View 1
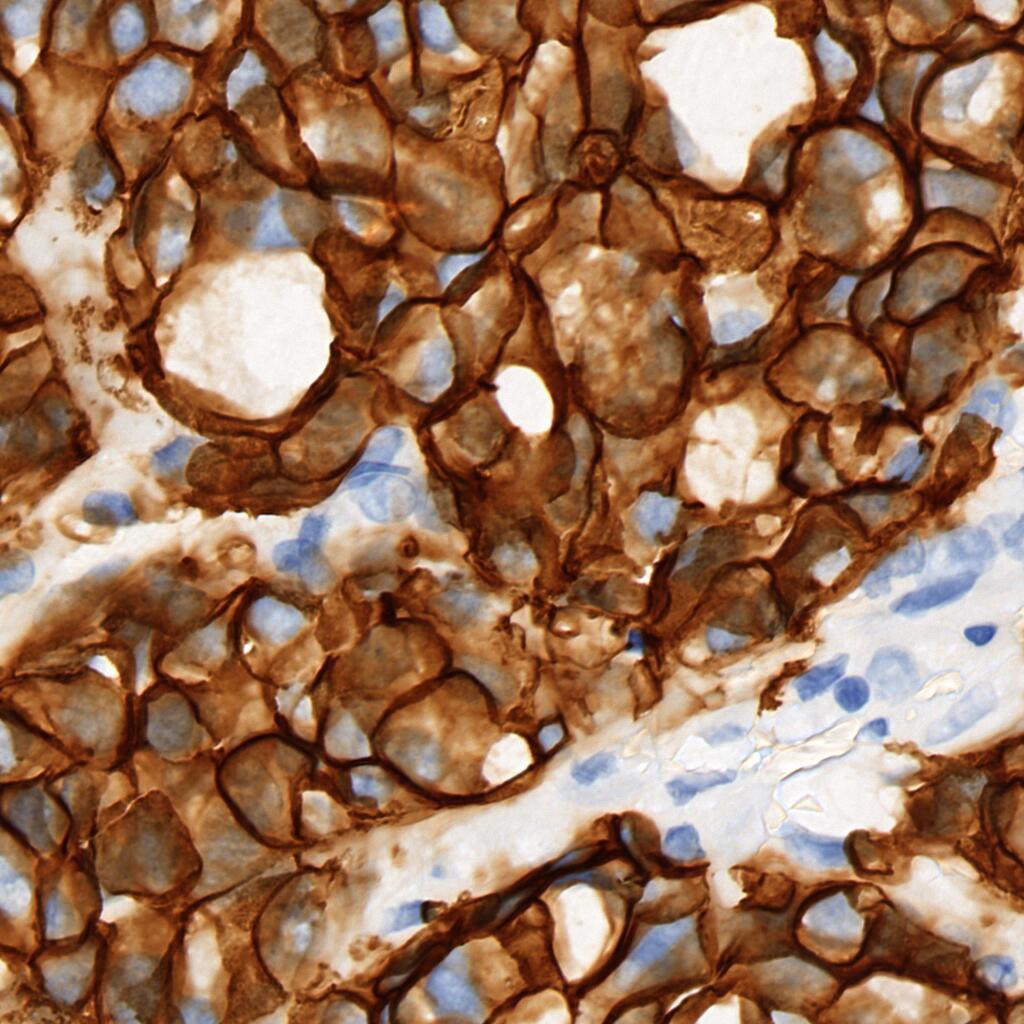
HER2 immunohistochemistry of breast cancer at high magnification.
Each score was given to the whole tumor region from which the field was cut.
The region is positive for HER2 by immunohistochemistry (score 3+).
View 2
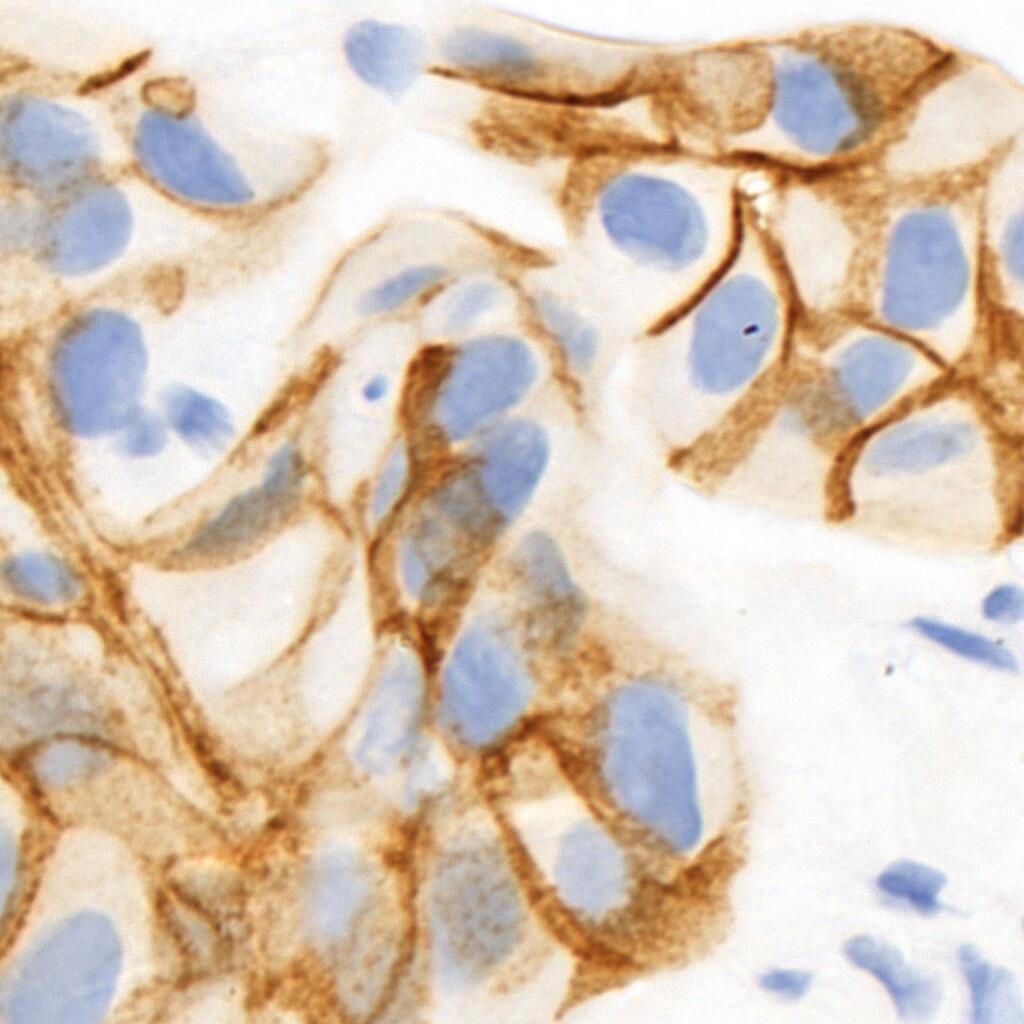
IHC score of the tumor region: 2+, equivocal. This score means weak to moderate circumferential membrane staining in over 10% of tumor cells.
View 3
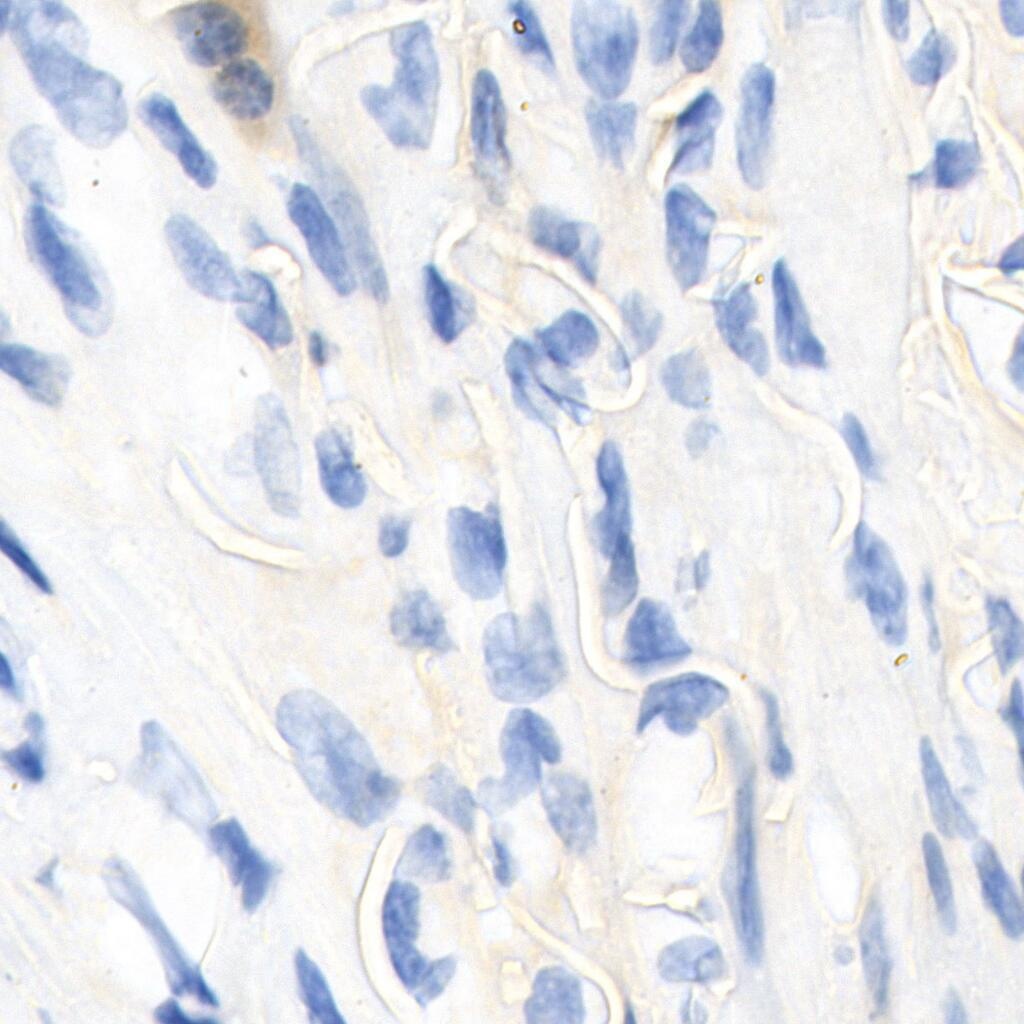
The region is negative for HER2 by immunohistochemistry (score 0).
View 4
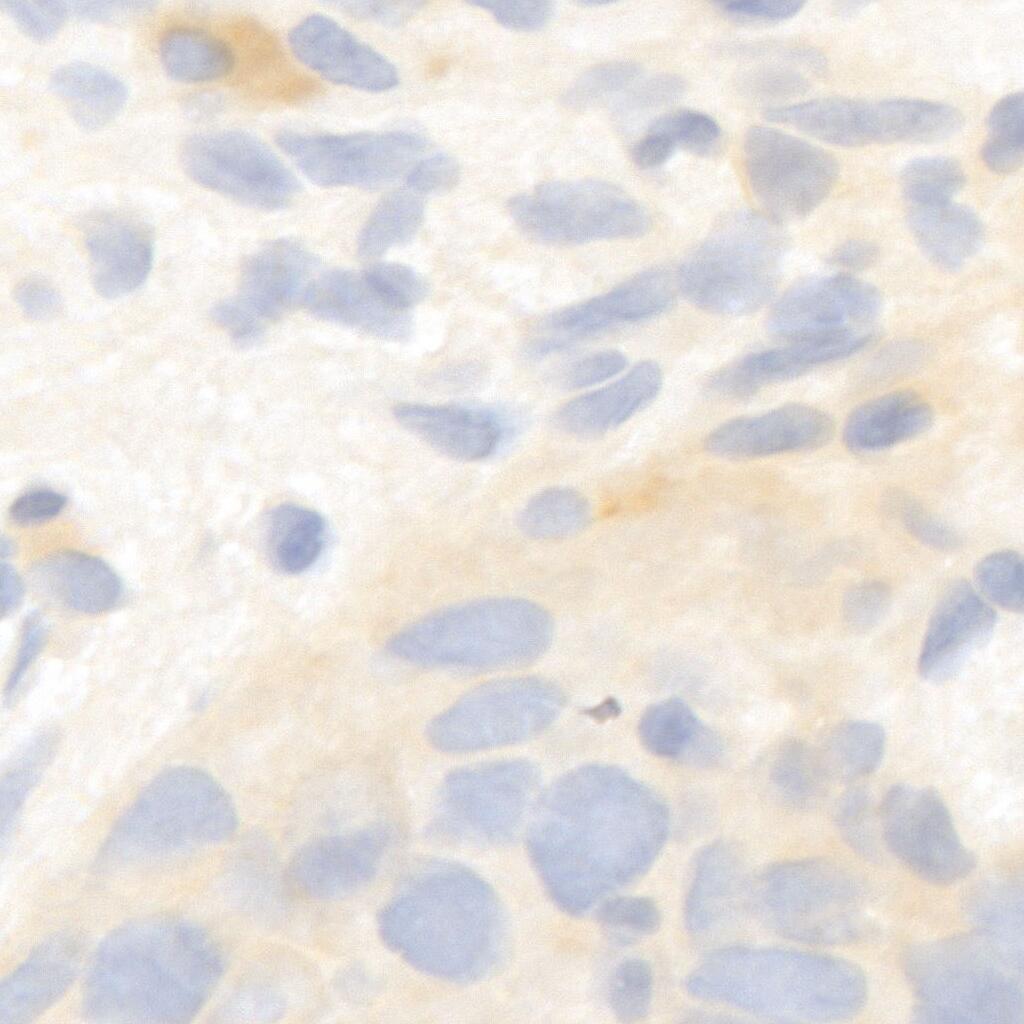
IHC score of the tumor region: 1+, negative.